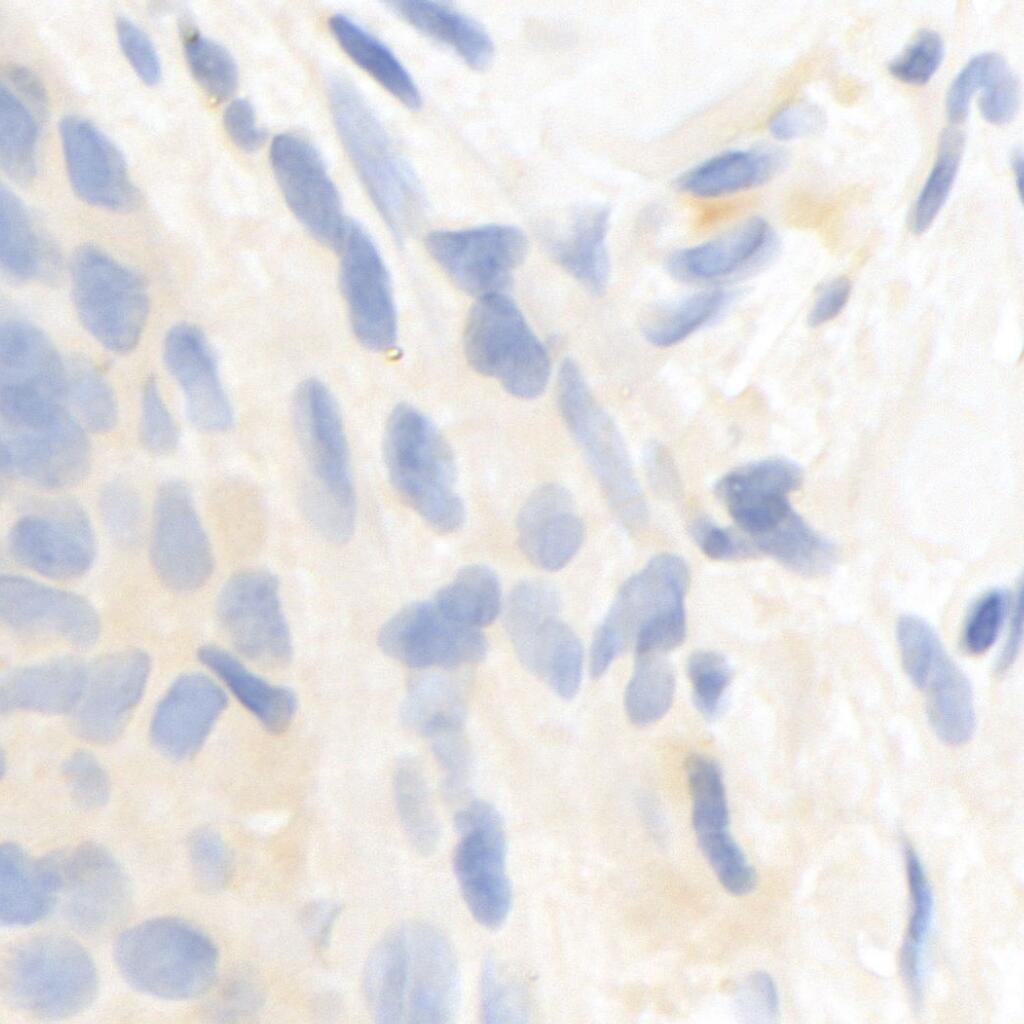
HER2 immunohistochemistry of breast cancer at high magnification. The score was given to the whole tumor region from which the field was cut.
The region is negative for HER2 by immunohistochemistry (score 0). A patient's HER2 score is read over the whole tumor, not one field.